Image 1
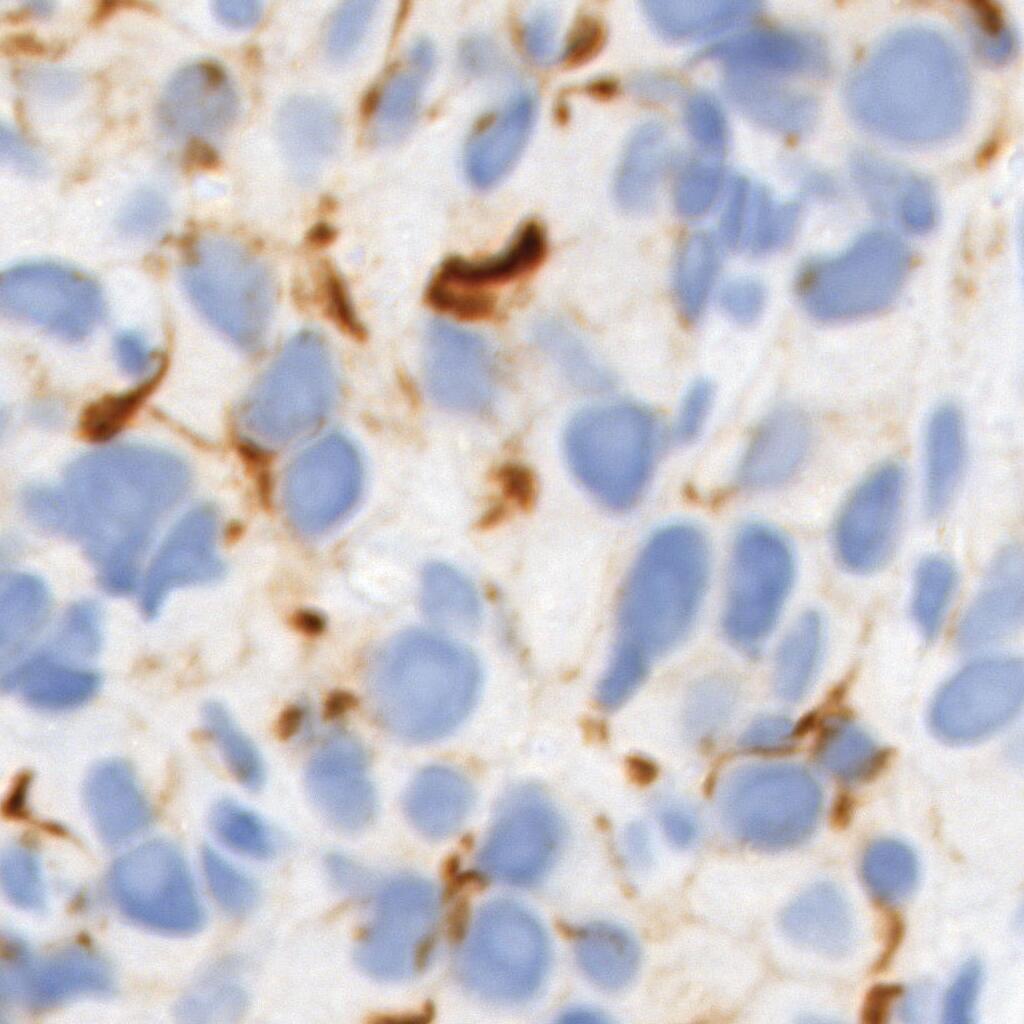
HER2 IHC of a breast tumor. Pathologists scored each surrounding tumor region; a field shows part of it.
{"region_her2_ihc_score": "1+", "interpretation": "negative"}
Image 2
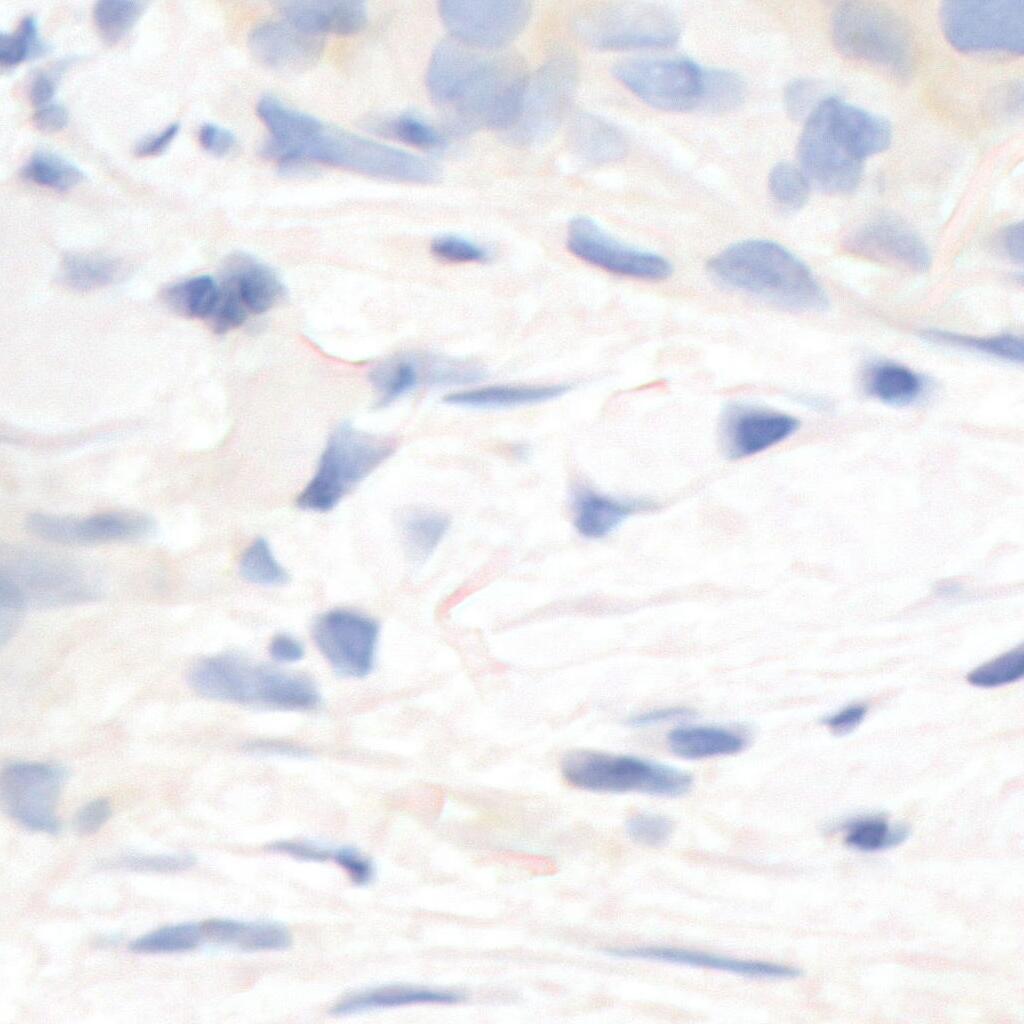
{"region_her2_score": "0", "interpretation": "negative"}
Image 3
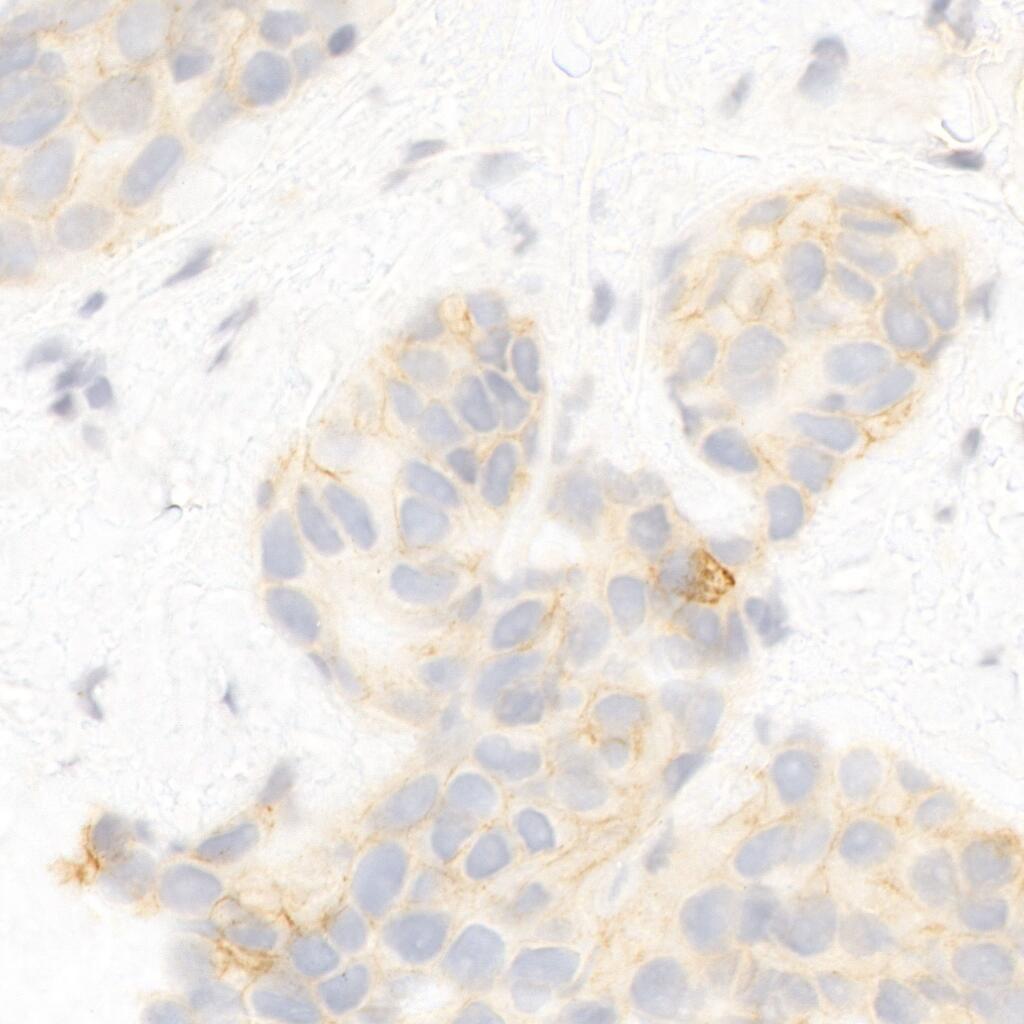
{"region_her2_score": "1+", "interpretation": "negative"}